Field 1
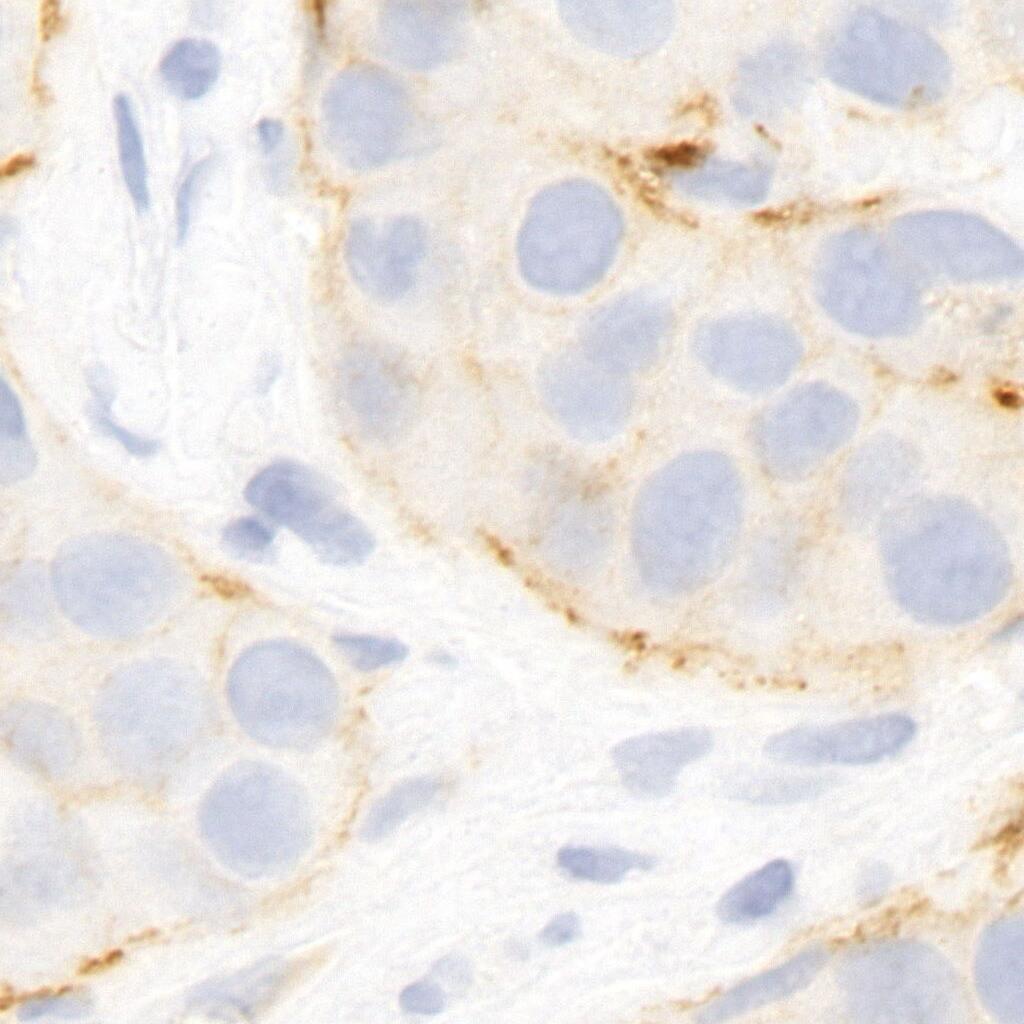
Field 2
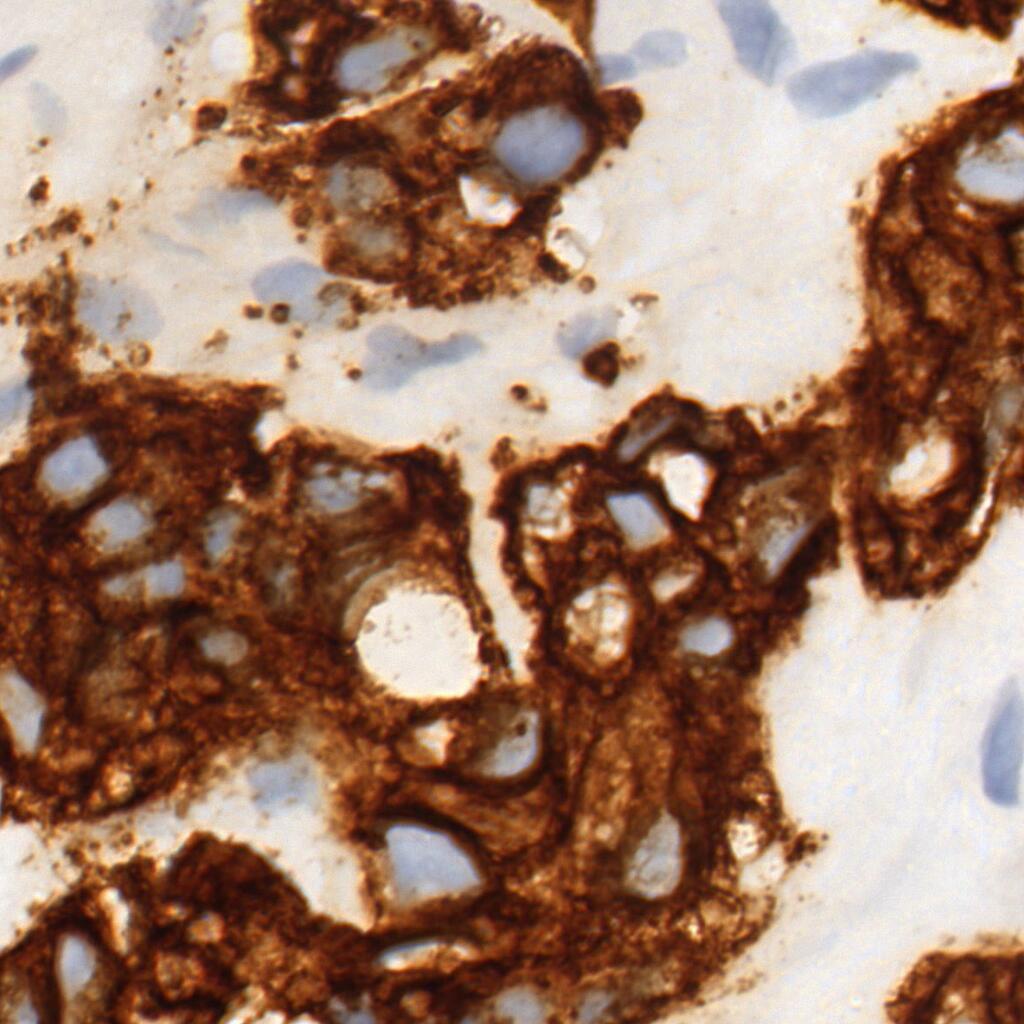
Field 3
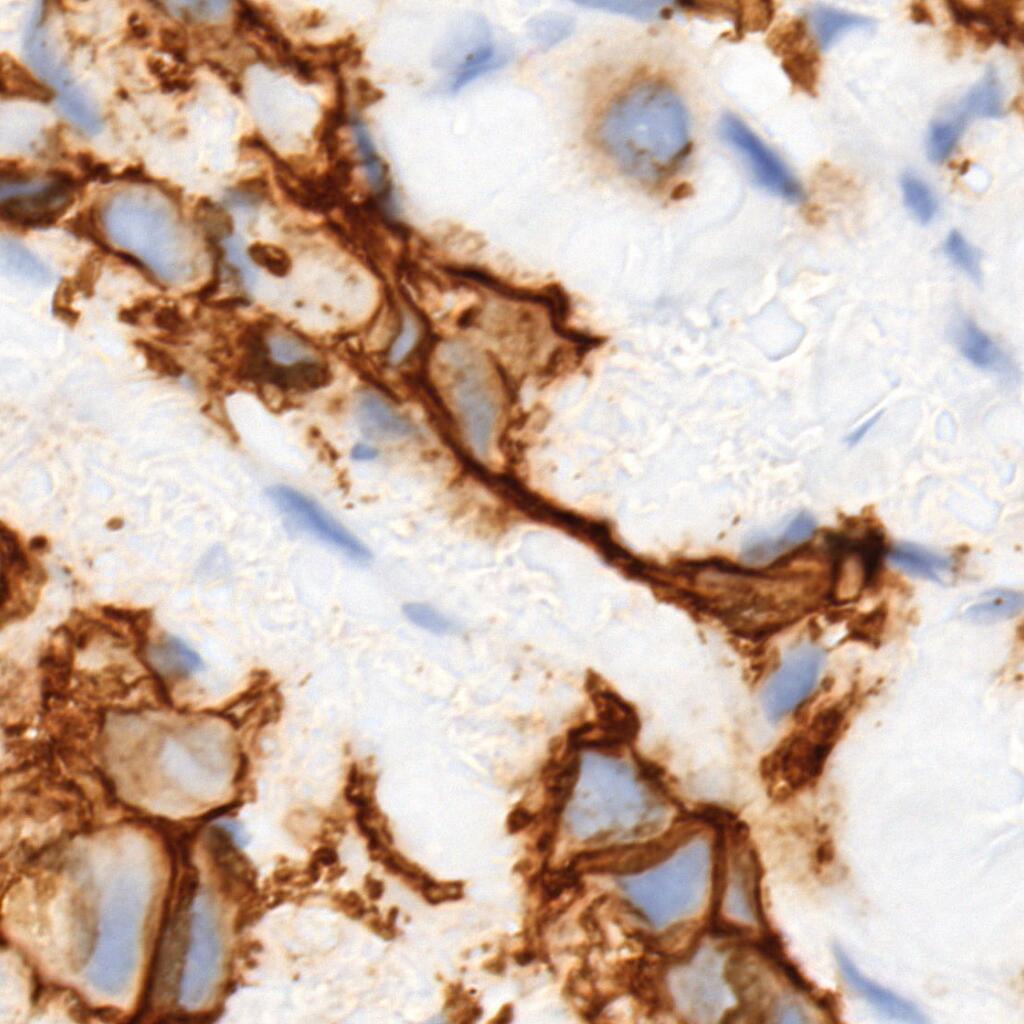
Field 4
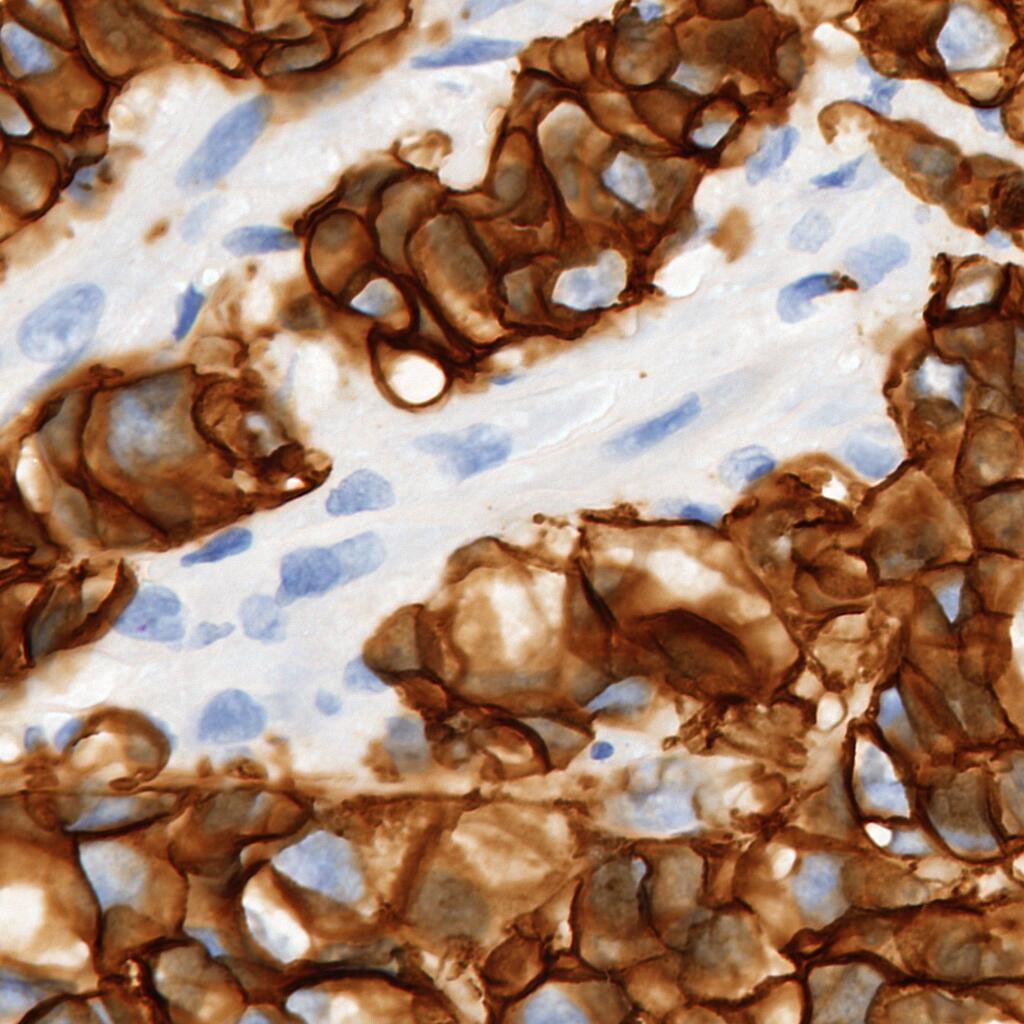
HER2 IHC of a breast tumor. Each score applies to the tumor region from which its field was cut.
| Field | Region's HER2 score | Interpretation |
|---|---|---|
| 1 | 1+ | negative |
| 2 | 3+ | positive |
| 3 | 3+ | positive |
| 4 | 3+ | positive |